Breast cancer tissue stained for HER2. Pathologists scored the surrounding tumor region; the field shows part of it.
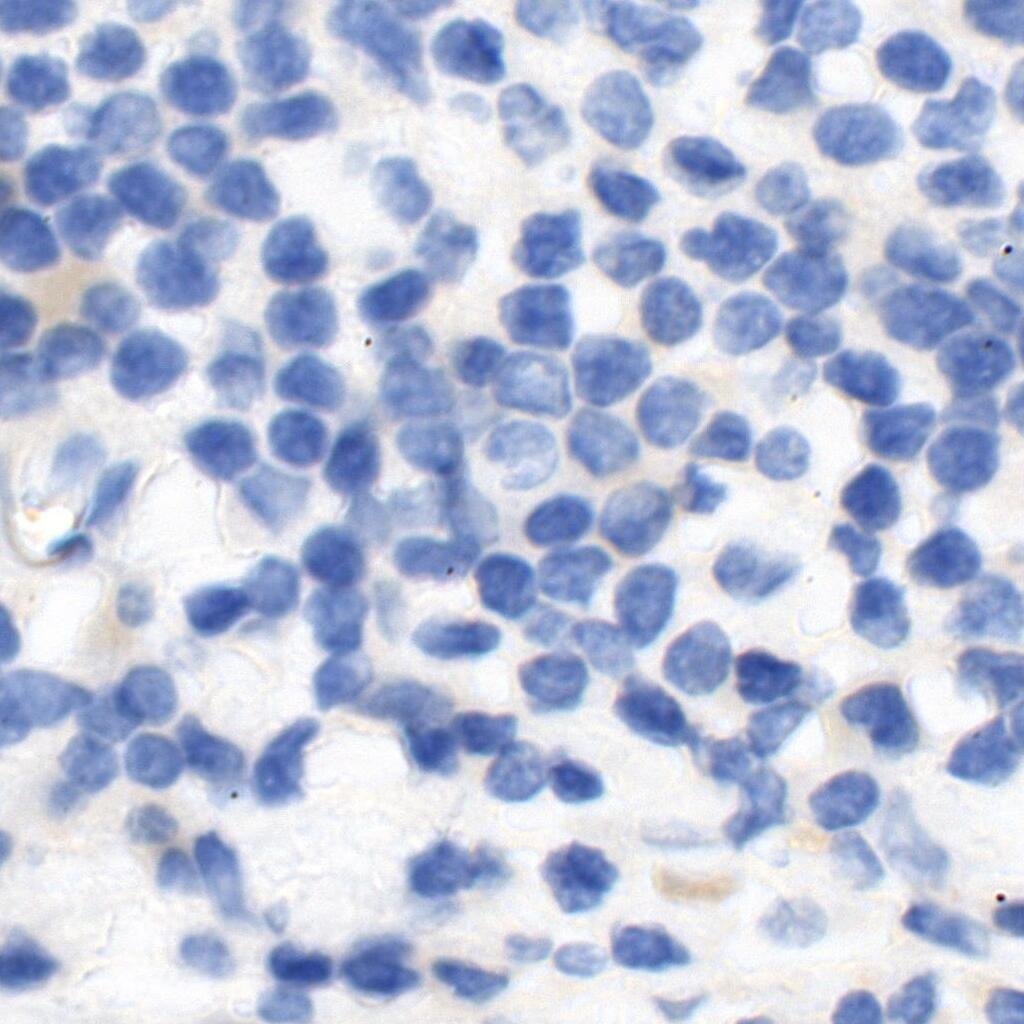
IHC score of the tumor region: 0, negative.